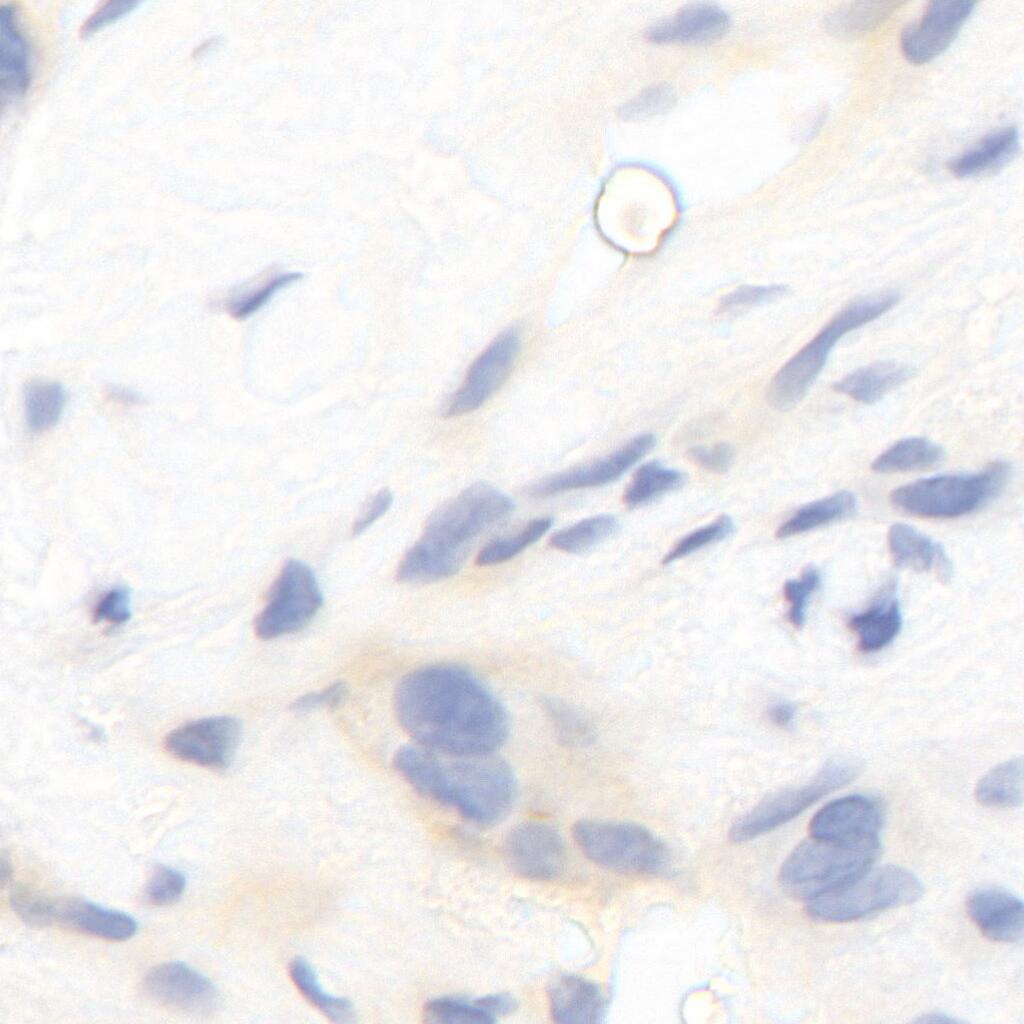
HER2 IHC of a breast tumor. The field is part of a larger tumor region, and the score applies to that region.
The region scores 0, which is negative.